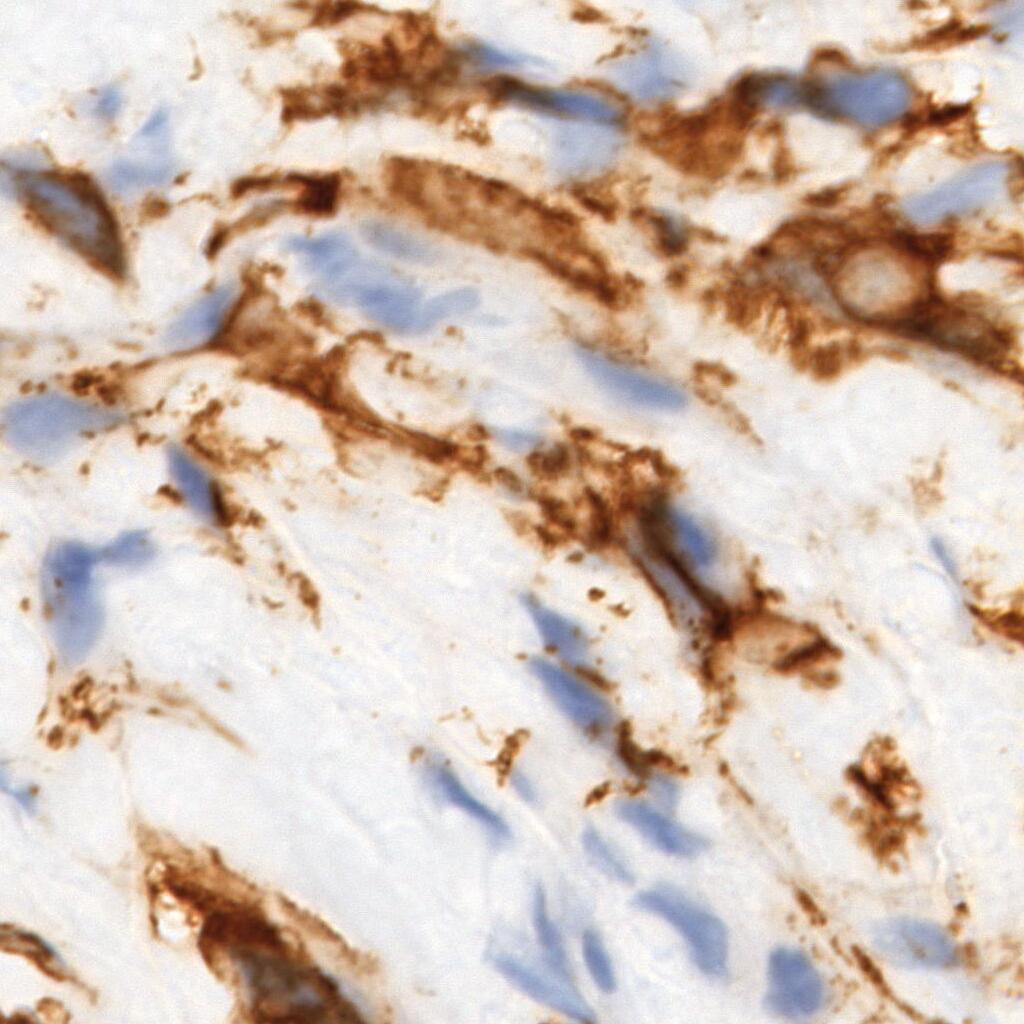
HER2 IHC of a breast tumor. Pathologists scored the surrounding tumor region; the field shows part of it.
HER2 score of the region: 3+
Interpretation: positive